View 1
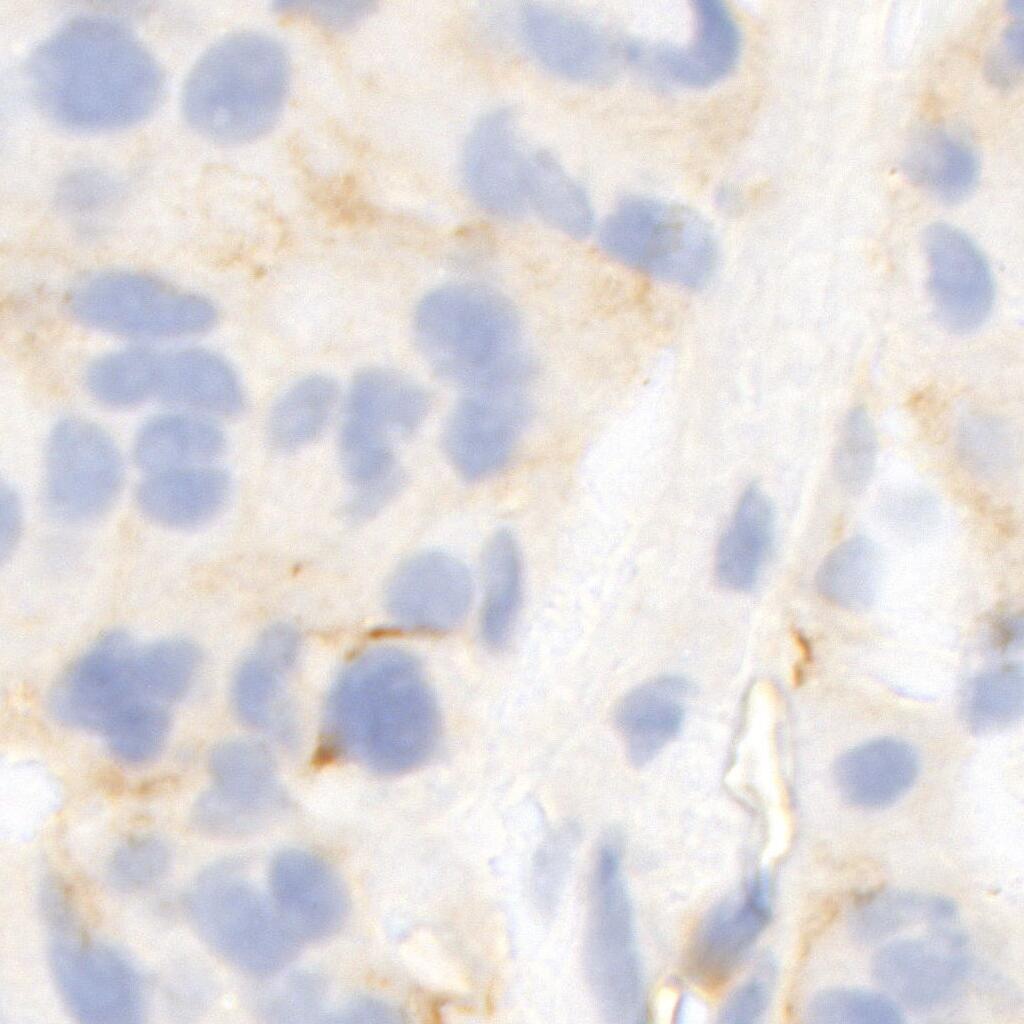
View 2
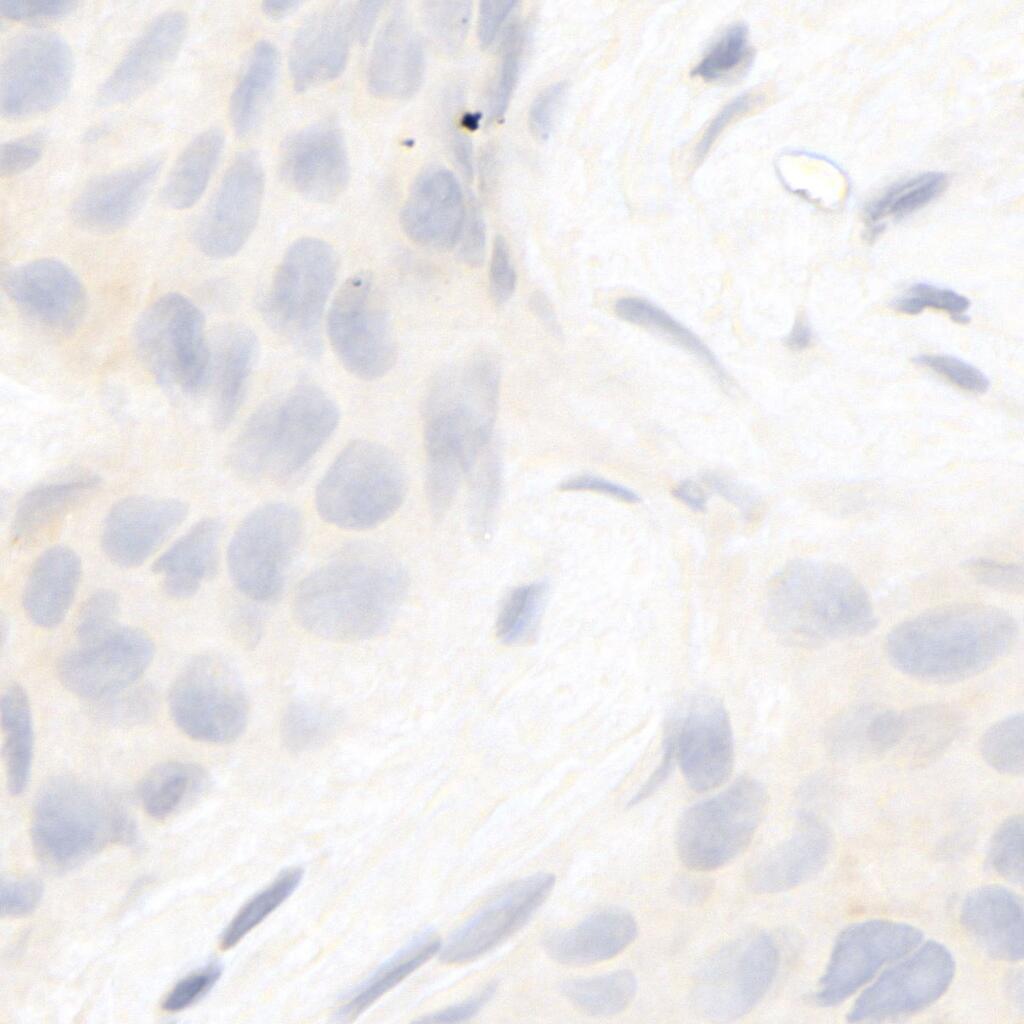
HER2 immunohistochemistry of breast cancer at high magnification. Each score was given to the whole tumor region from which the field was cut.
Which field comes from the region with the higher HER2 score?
The region of View 1 (1+) scores higher than the region of View 2 (0).
View 1: negative.
View 2: negative.